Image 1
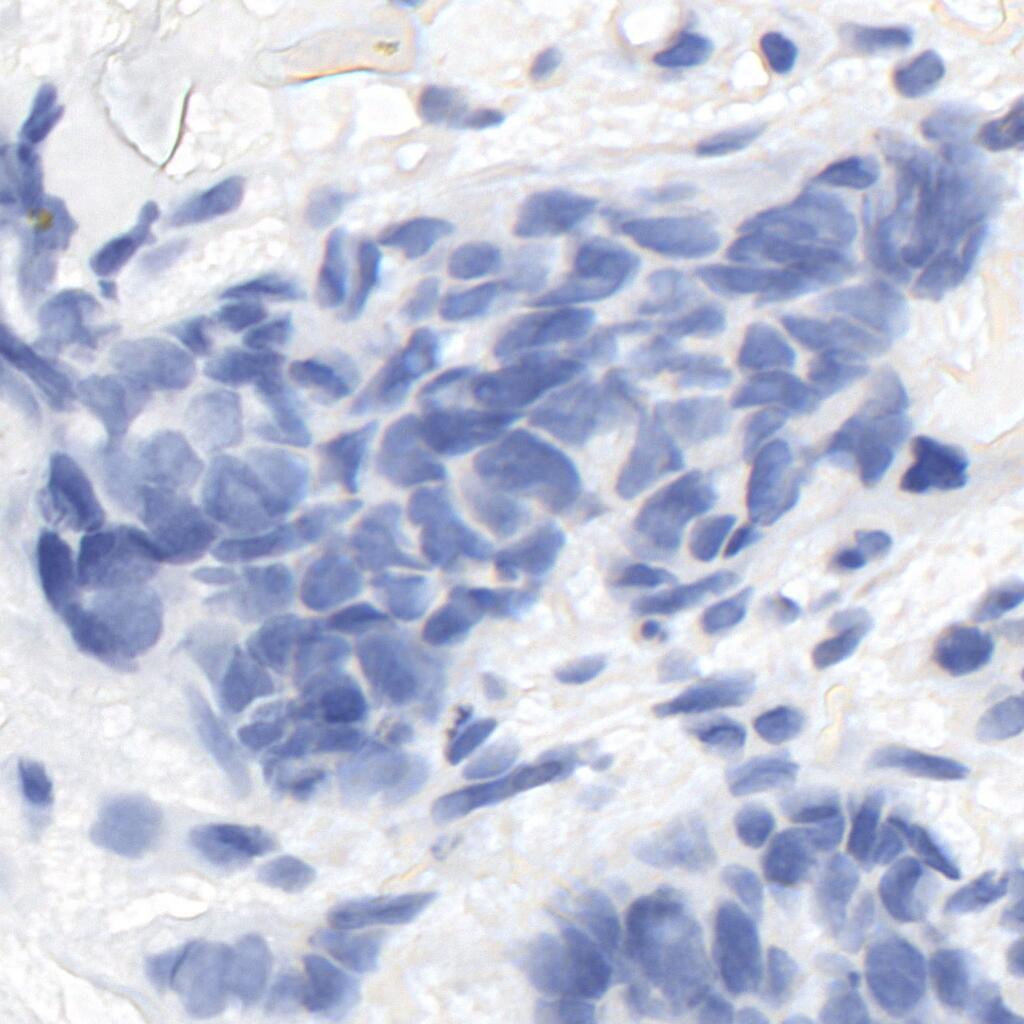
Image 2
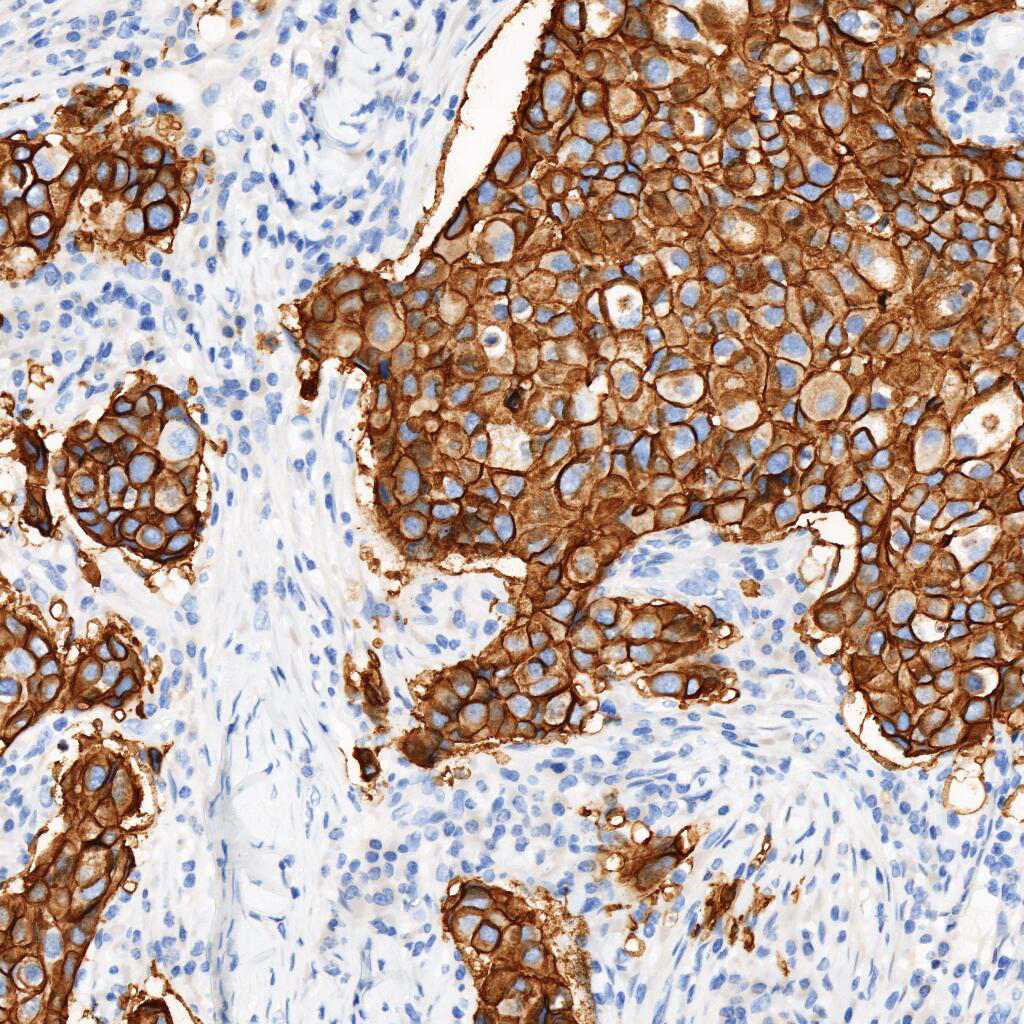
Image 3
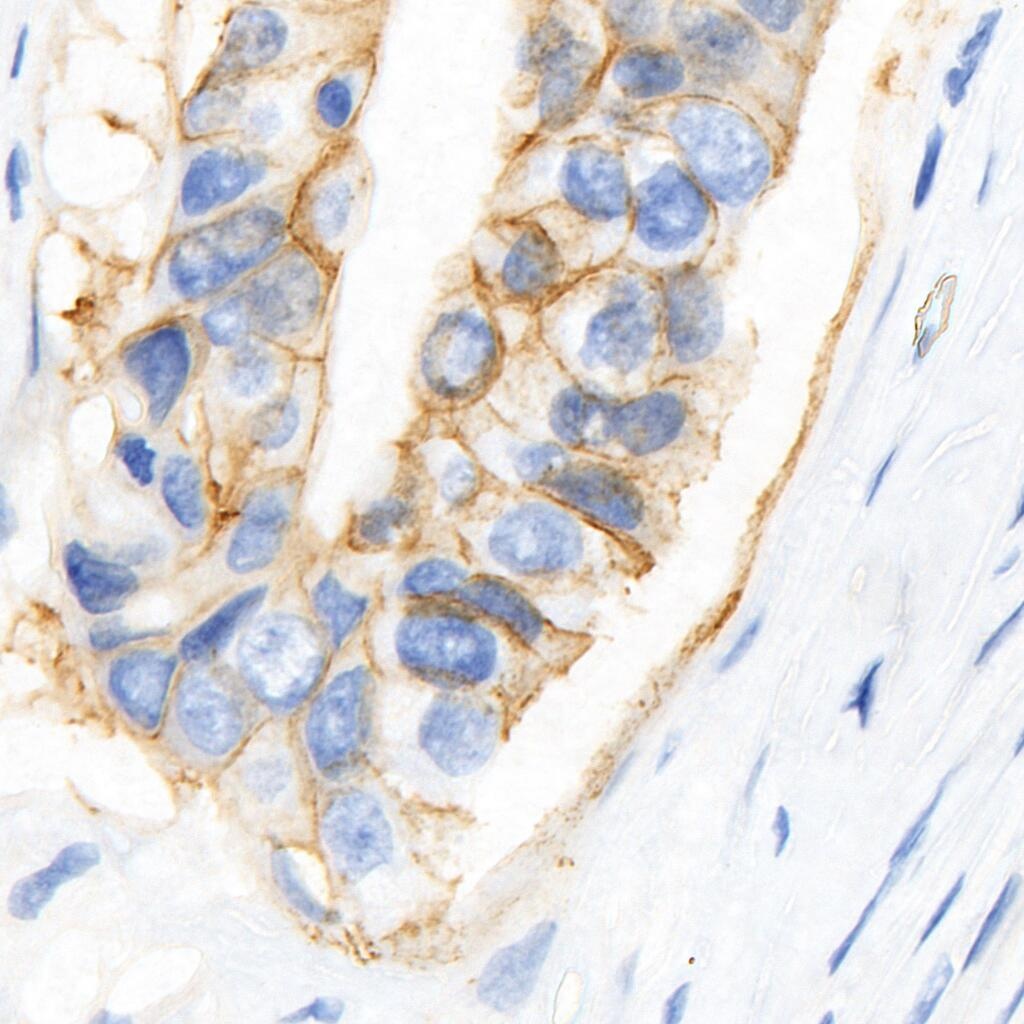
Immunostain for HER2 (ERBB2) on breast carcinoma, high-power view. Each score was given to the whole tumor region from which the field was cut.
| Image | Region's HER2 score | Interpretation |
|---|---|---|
| 1 | 0 | negative |
| 2 | 3+ | positive |
| 3 | 2+ | equivocal |